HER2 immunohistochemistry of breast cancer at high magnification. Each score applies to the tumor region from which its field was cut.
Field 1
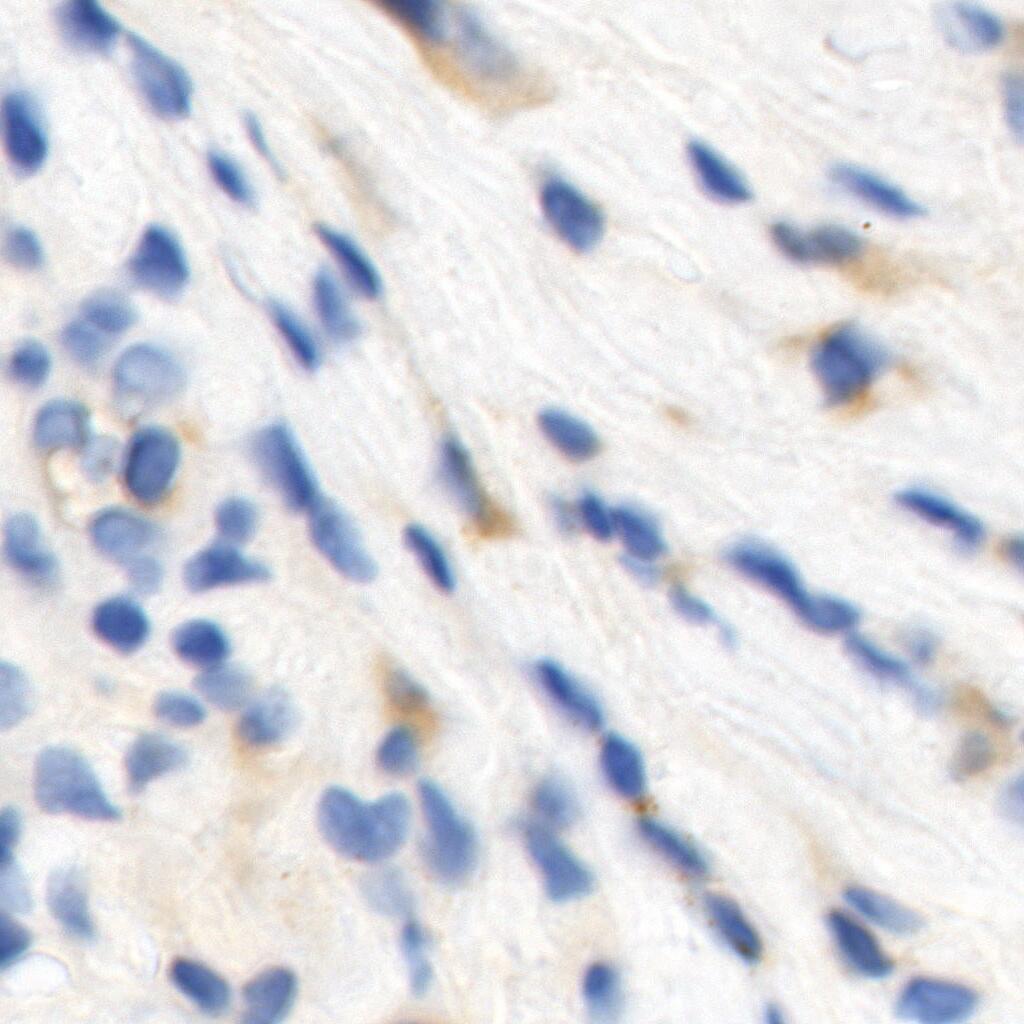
{"region_her2_ihc_score": "0", "interpretation": "negative"}
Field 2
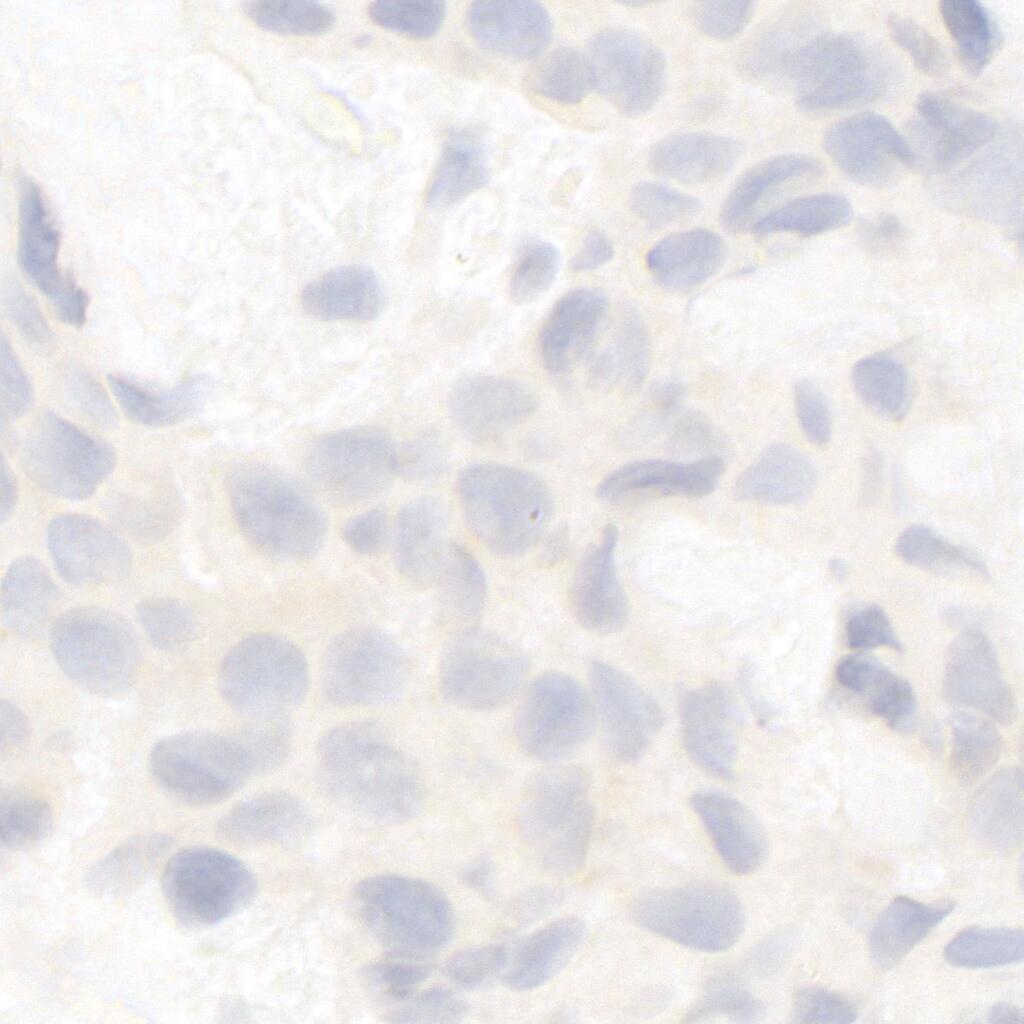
{"region_her2_score": "0", "interpretation": "negative"}